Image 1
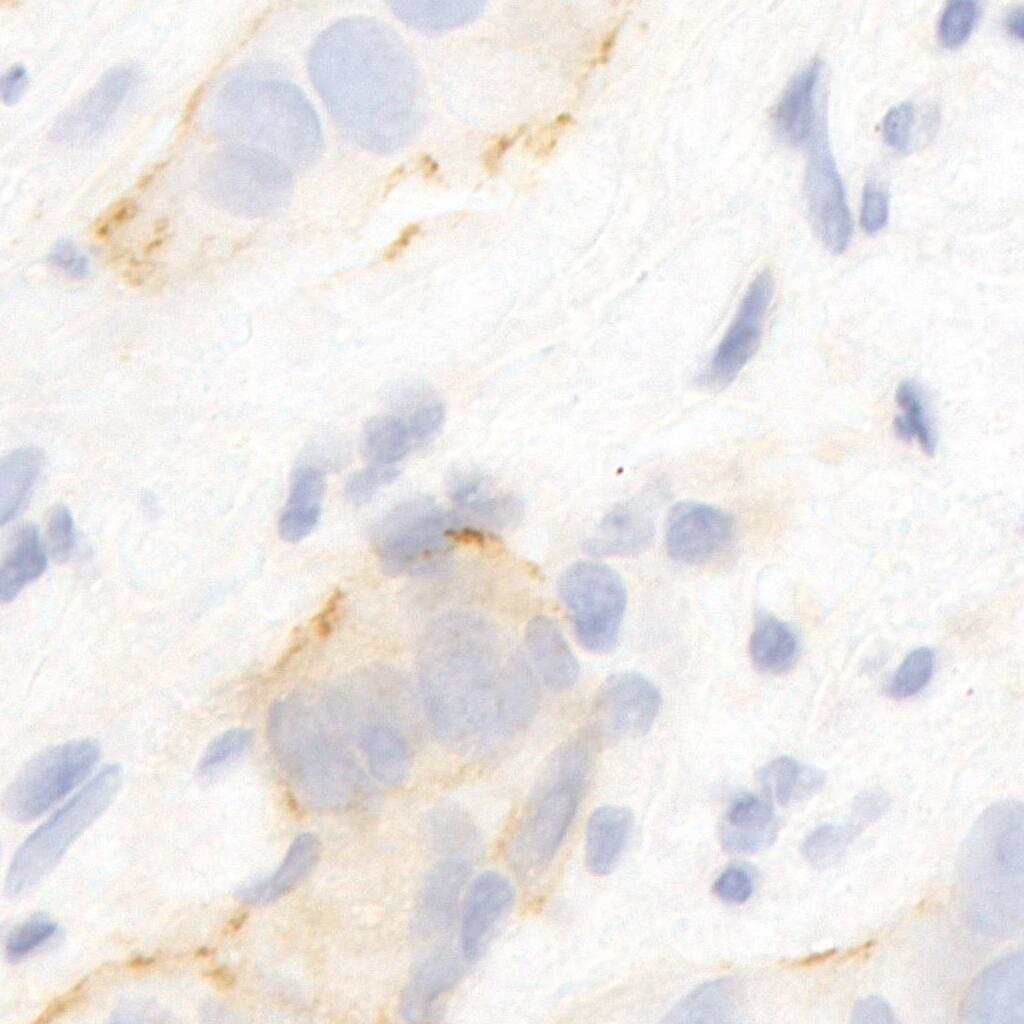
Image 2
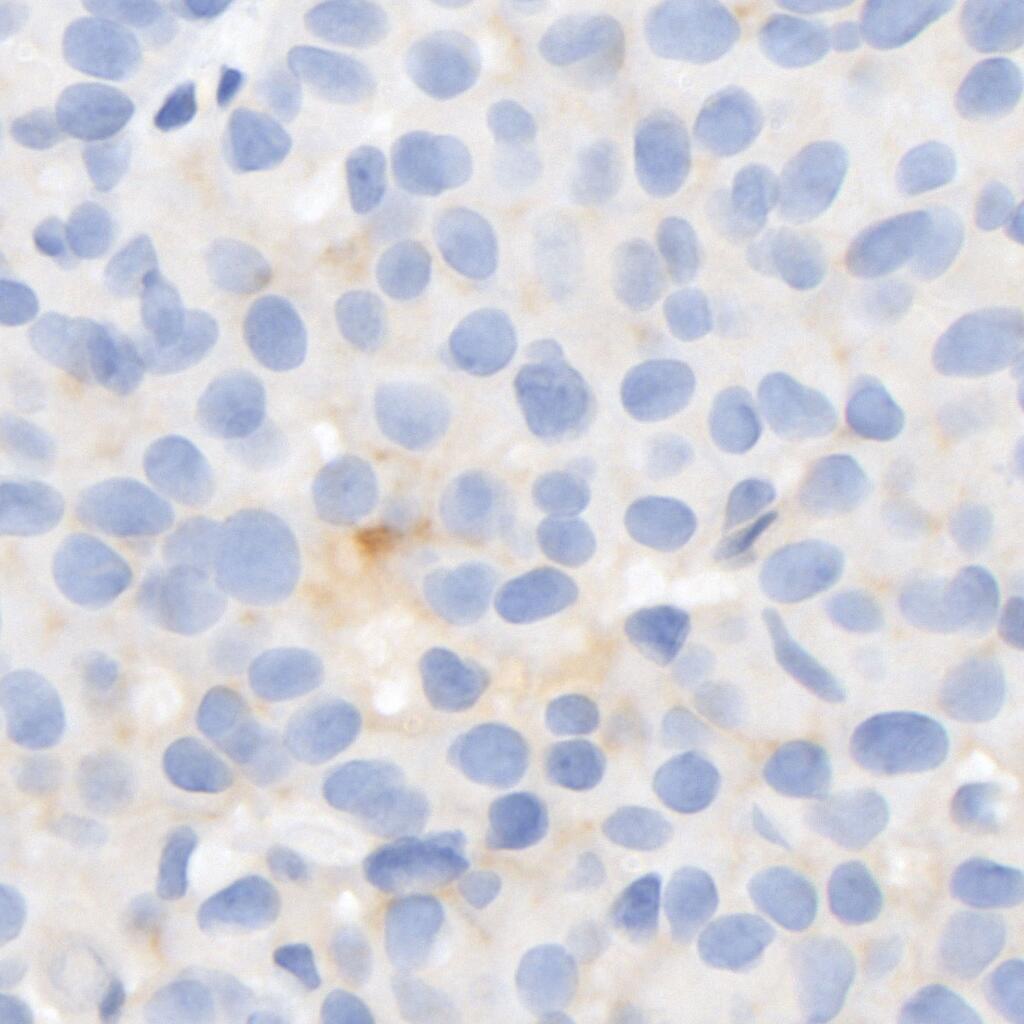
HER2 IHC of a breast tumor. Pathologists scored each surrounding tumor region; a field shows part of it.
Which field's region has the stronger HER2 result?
The region of Image 1 (1+) scores higher than the region of Image 2 (0).
Image 1: negative.
Image 2: negative.